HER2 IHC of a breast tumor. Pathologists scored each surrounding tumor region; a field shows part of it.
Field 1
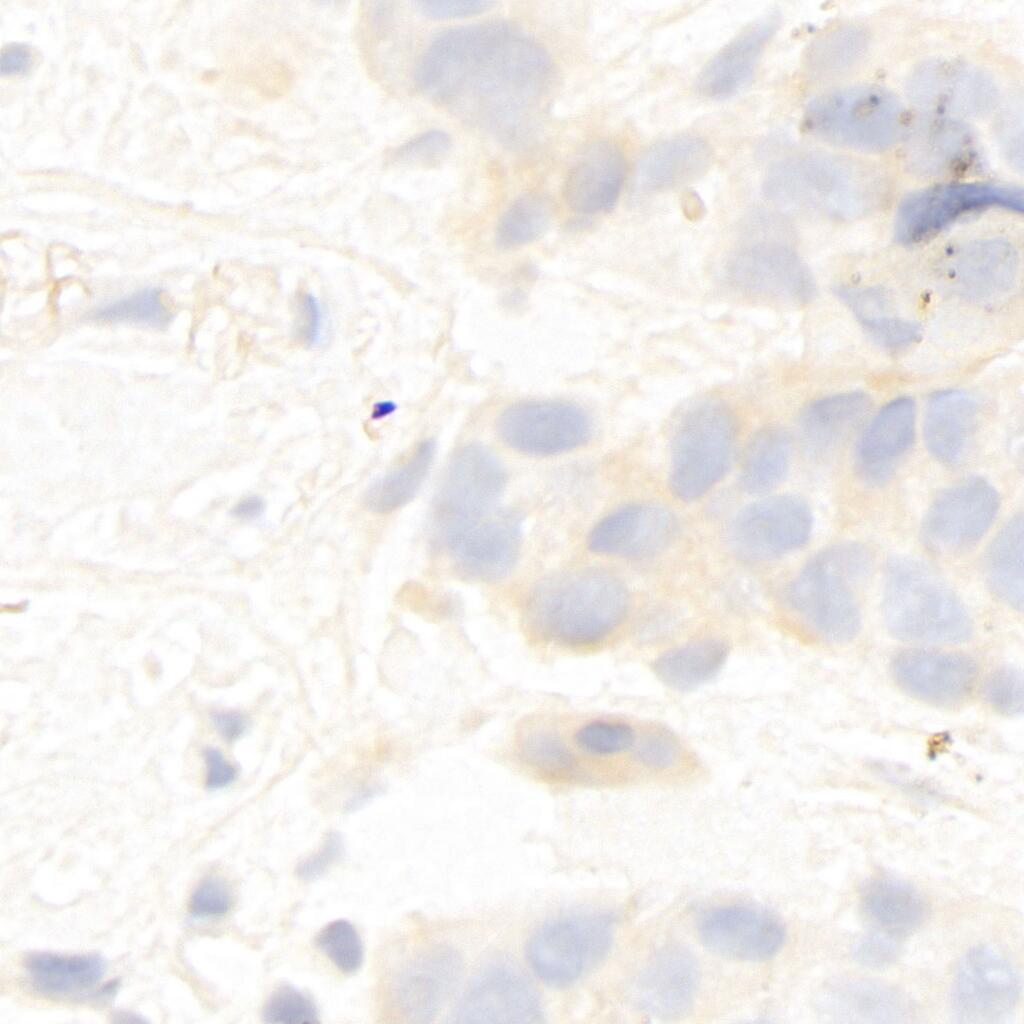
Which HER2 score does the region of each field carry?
IHC score of the tumor region: 0 (negative).
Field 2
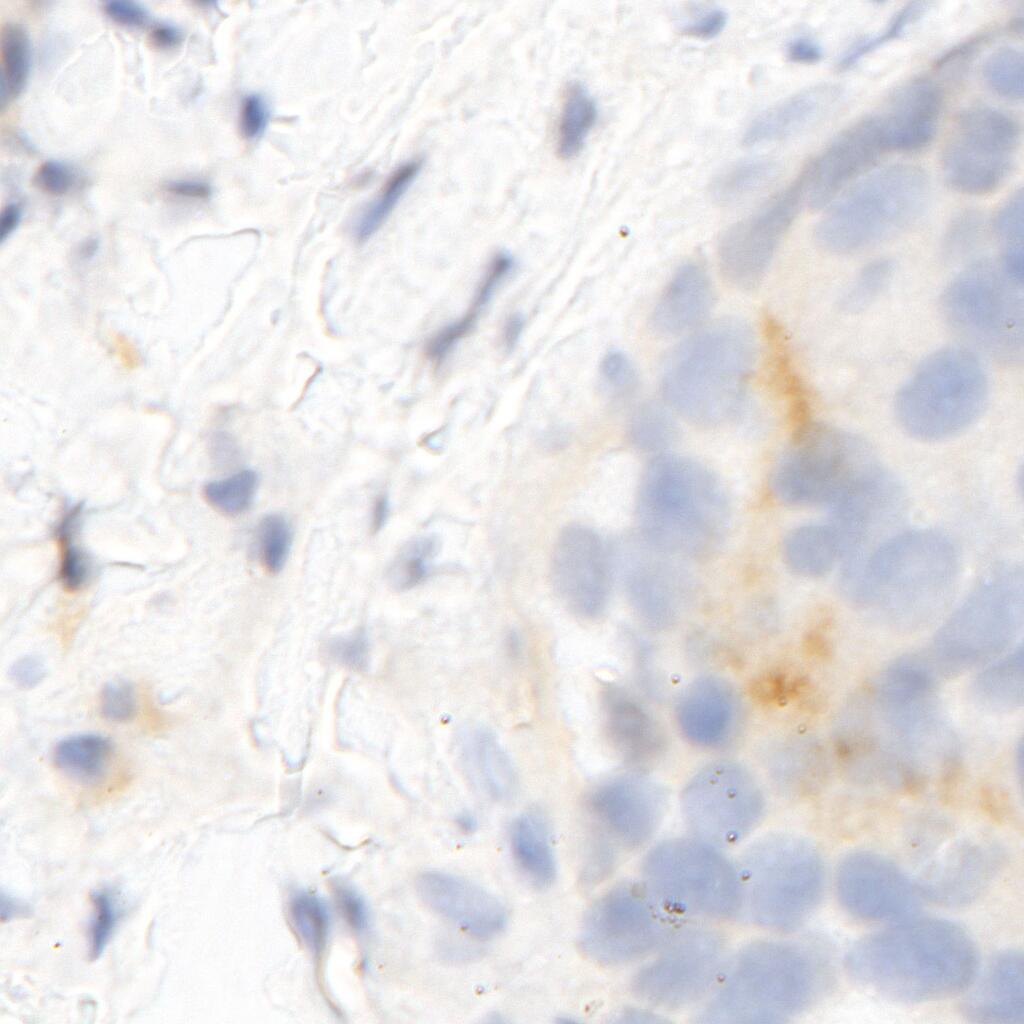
The region is negative for HER2 by immunohistochemistry (score 0).